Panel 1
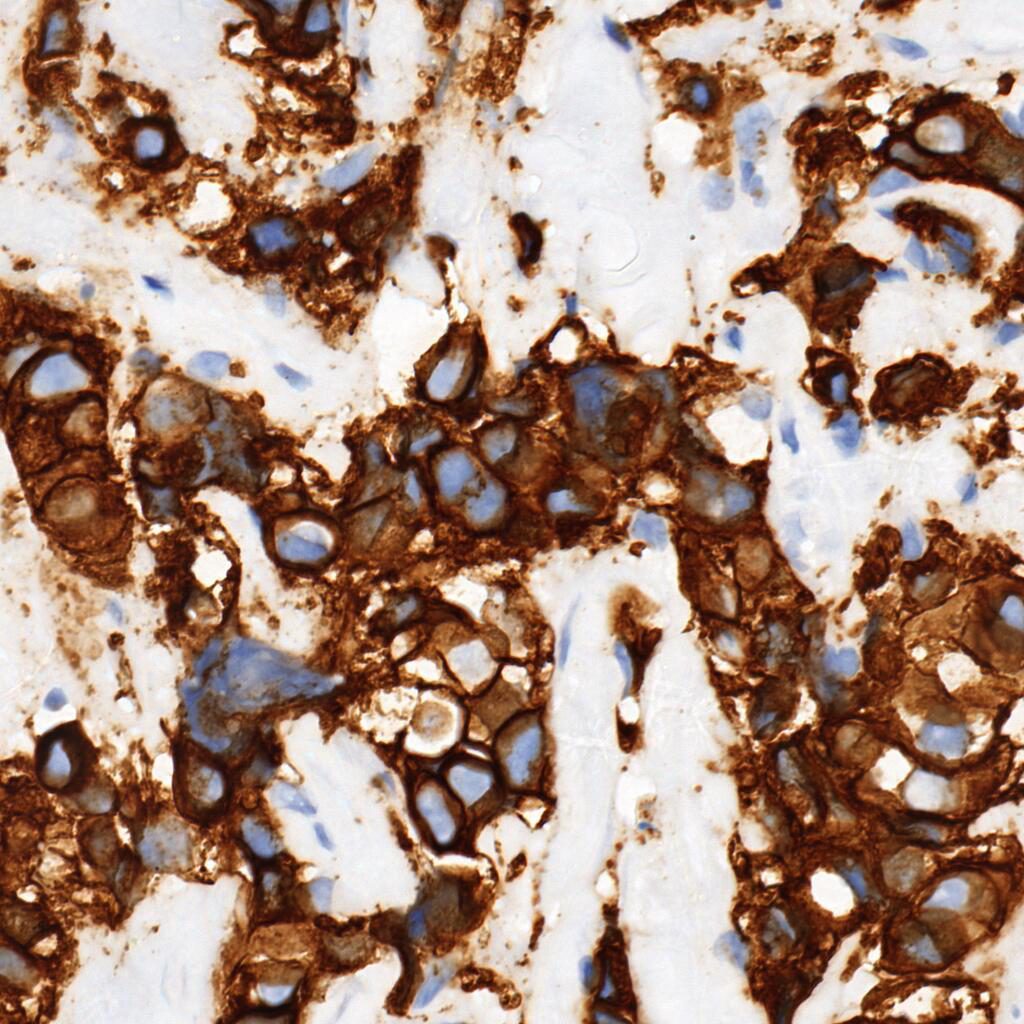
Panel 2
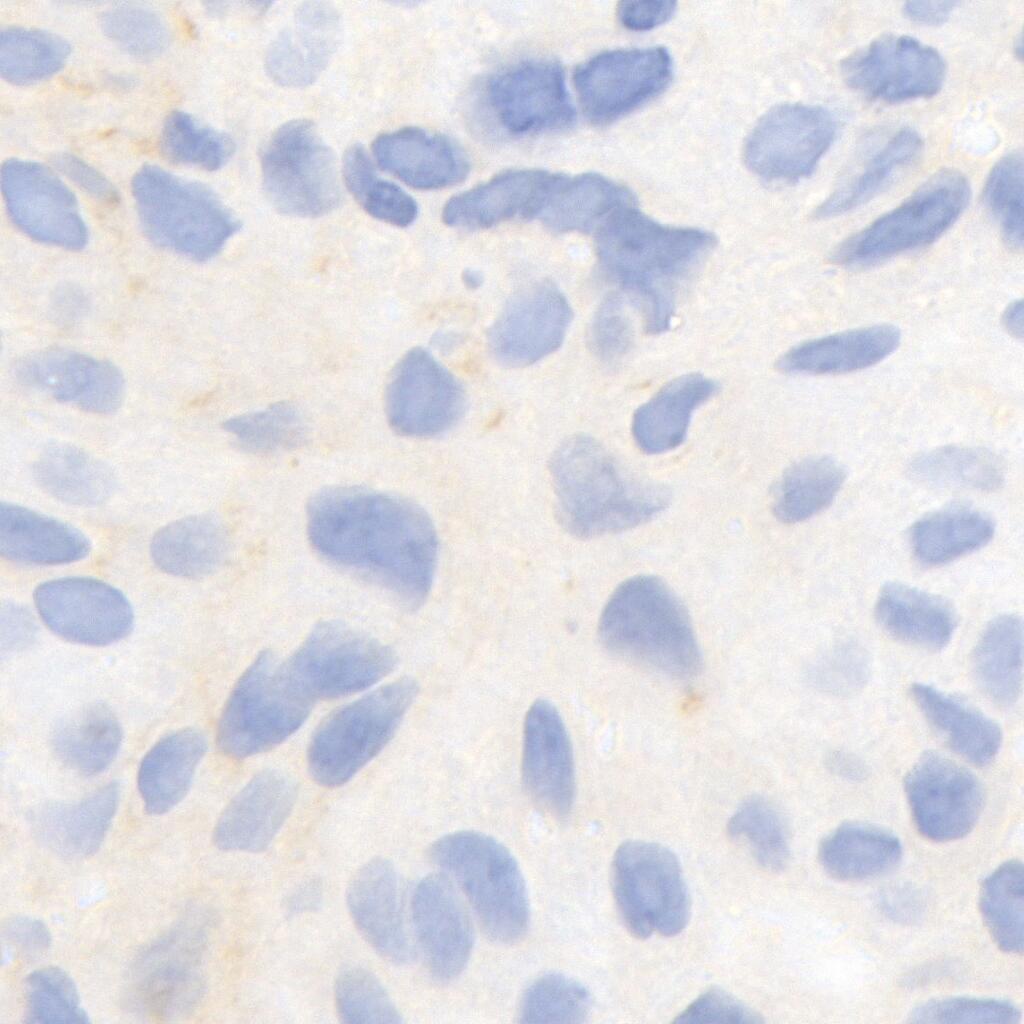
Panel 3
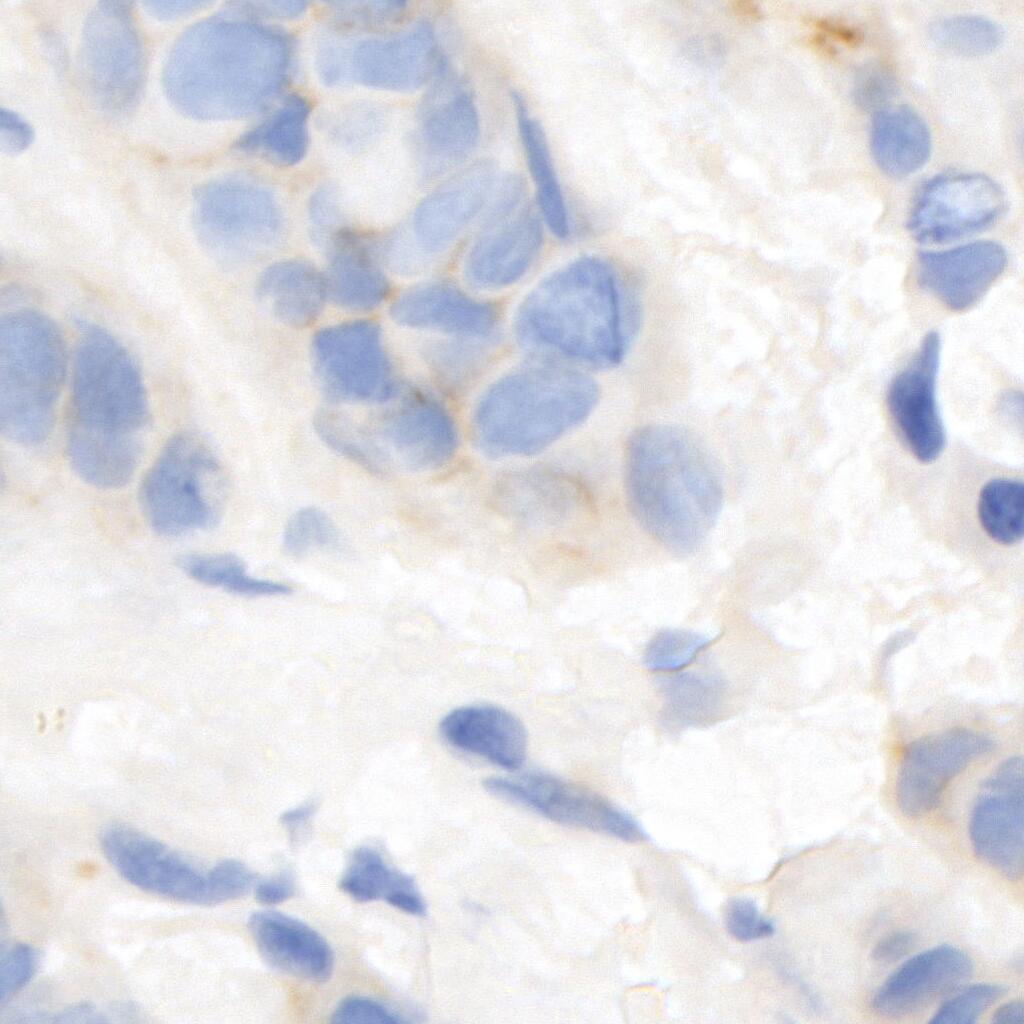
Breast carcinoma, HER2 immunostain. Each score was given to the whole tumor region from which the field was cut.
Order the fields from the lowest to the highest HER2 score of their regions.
Panel 2 (0), Panel 3 (1+), Panel 1 (3+).
Panel 1: positive.
Panel 2: negative.
Panel 3: negative.